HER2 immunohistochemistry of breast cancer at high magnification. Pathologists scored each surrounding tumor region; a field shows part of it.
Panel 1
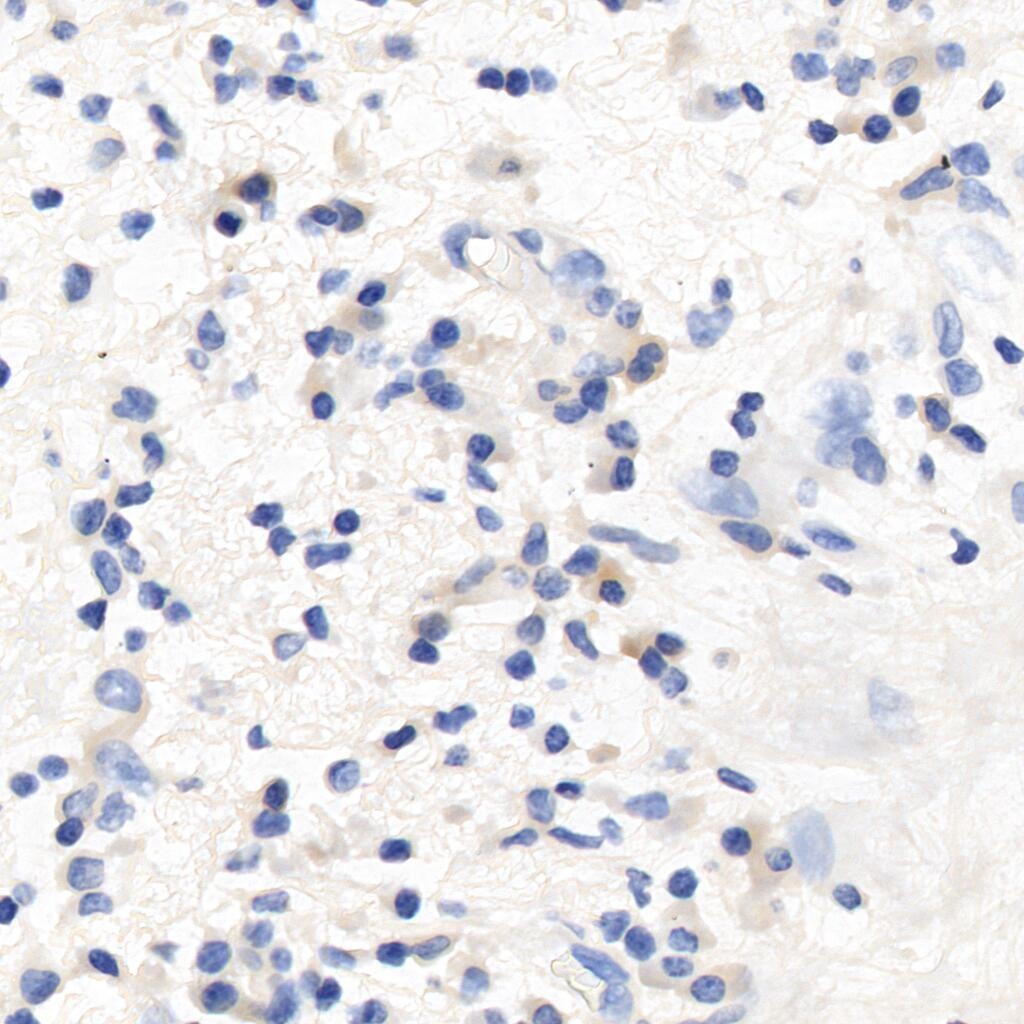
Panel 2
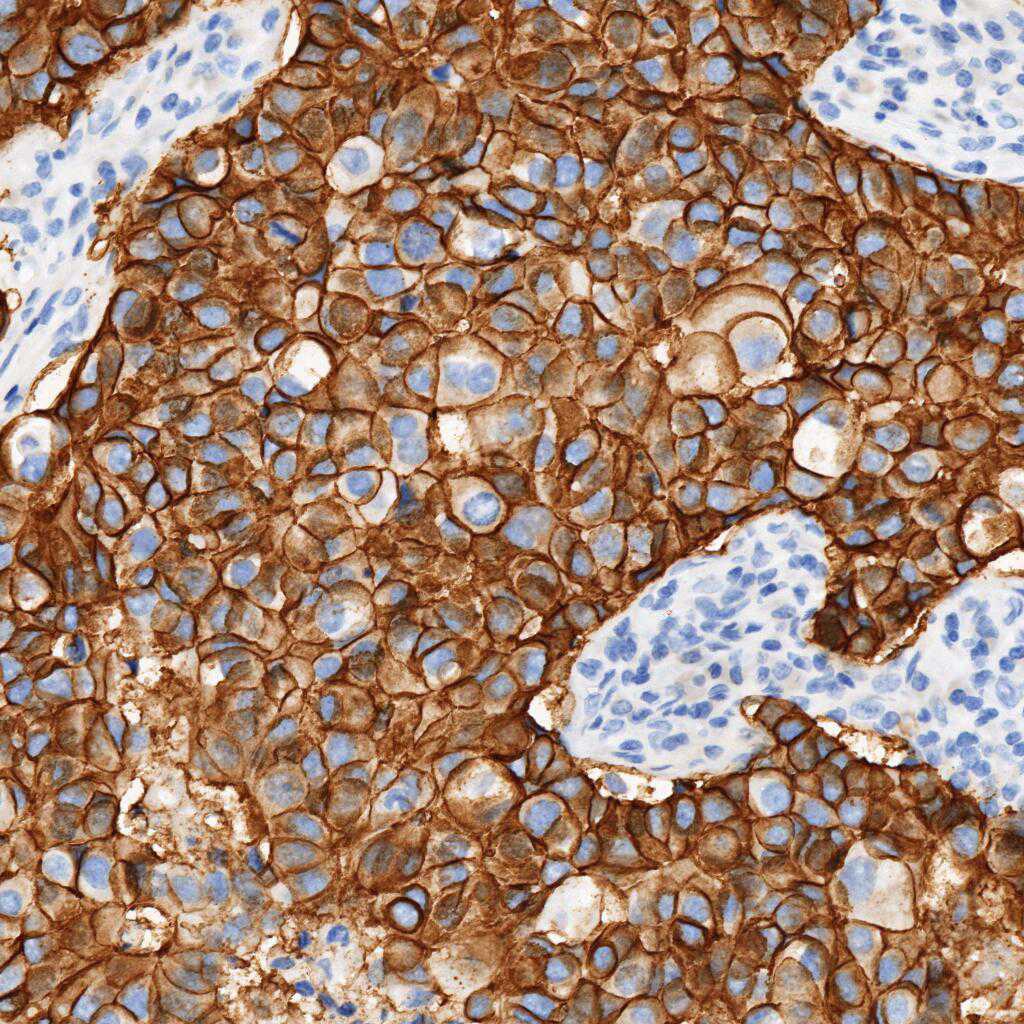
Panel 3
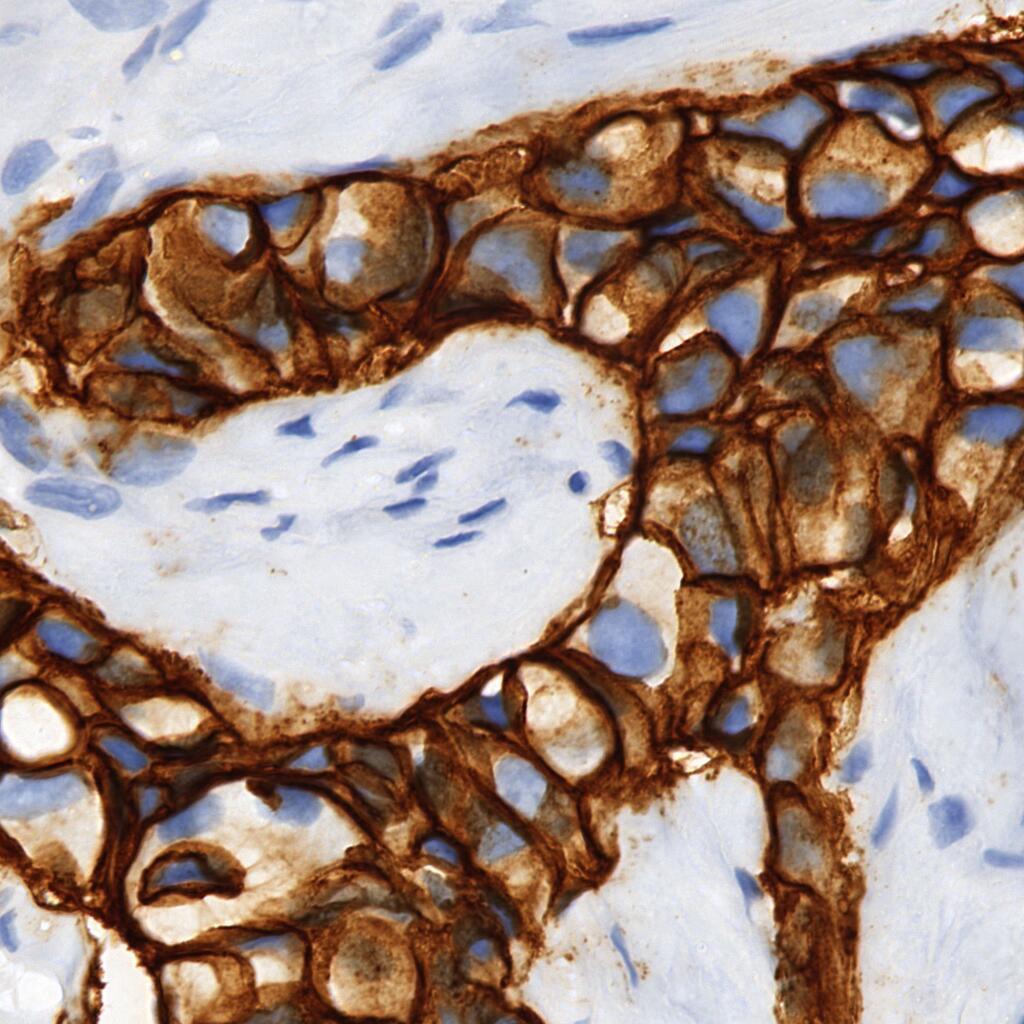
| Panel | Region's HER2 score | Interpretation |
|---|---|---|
| 1 | 0 | negative |
| 2 | 3+ | positive |
| 3 | 3+ | positive |